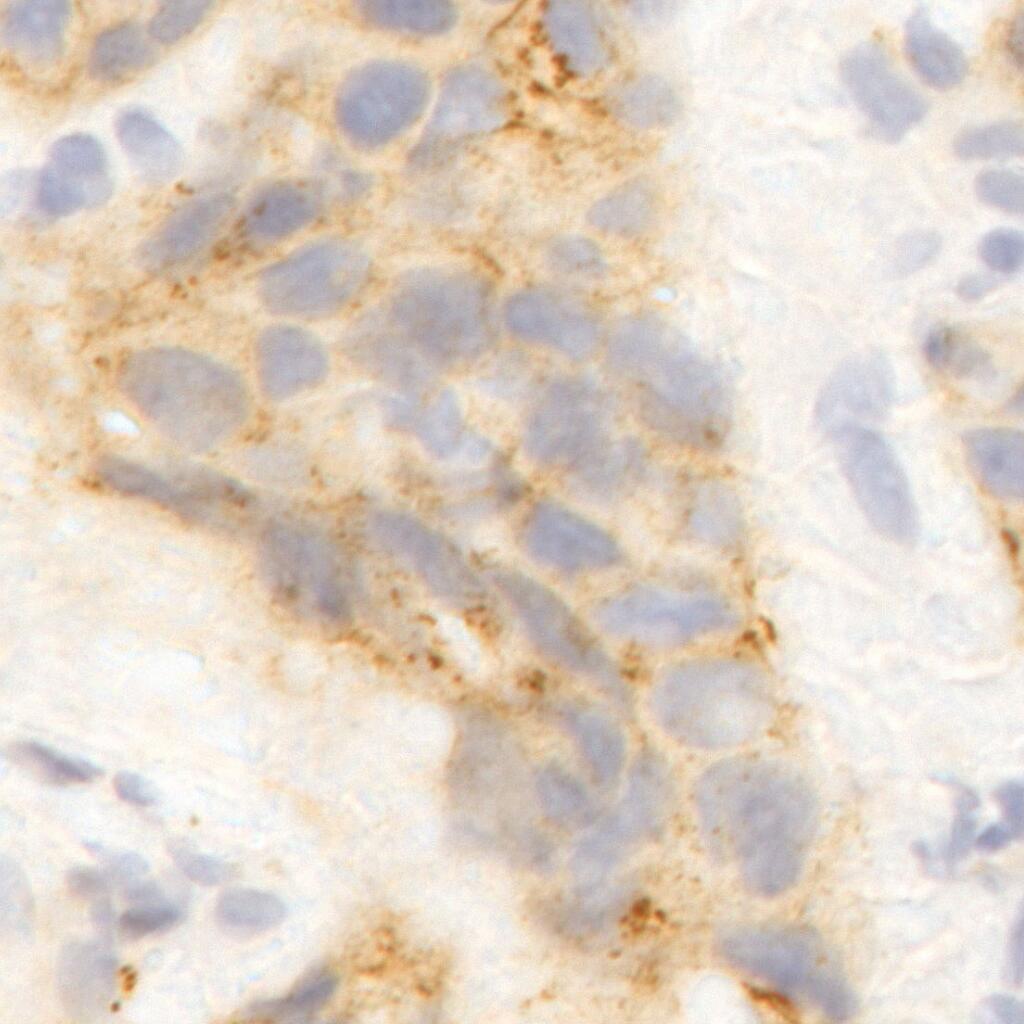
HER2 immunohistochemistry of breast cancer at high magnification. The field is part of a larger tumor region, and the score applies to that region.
The region scores 1+, a score defined as faint or weak, incomplete membrane staining. The result is negative.